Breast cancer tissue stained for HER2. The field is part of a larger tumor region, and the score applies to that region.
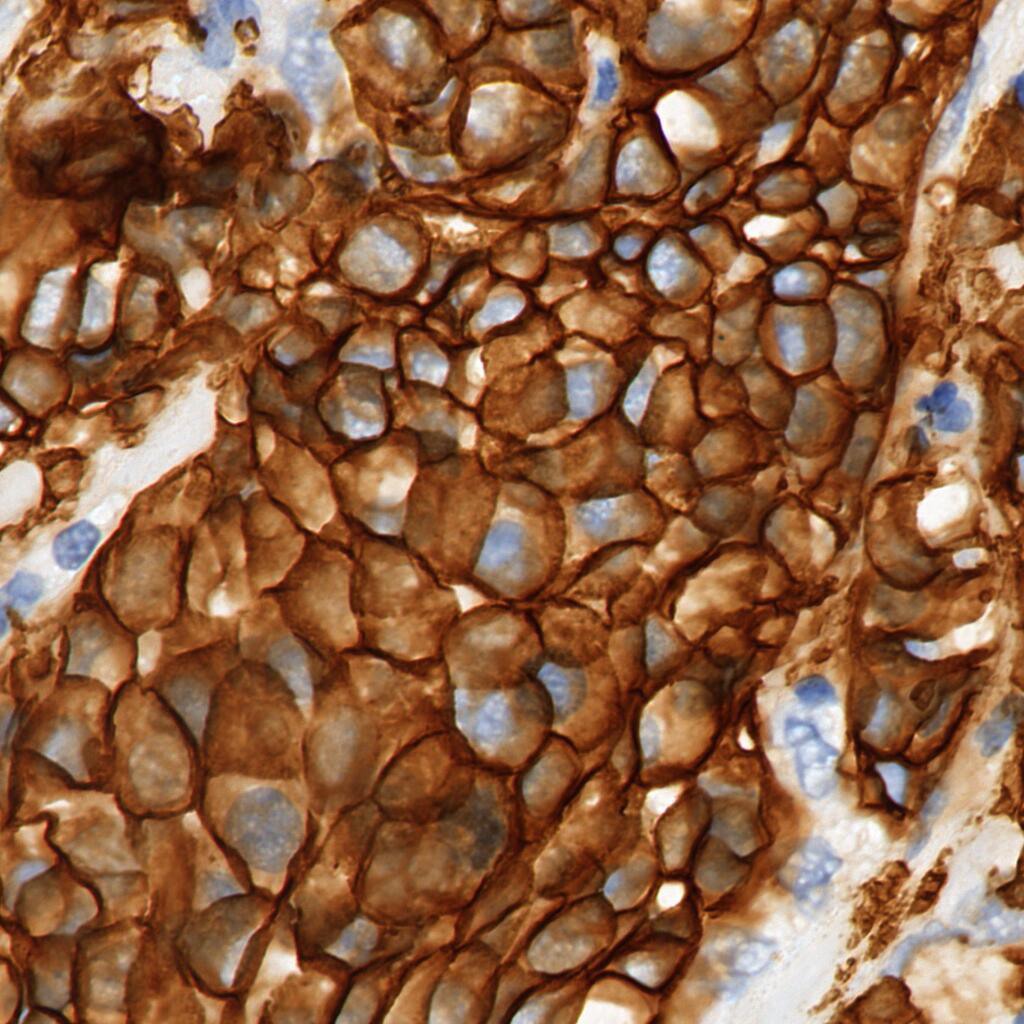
The region scores 3+, a score defined as strong, complete circumferential membrane staining in more than 10% of tumor cells. The result is positive. One field does not decide a patient's score, which is read over all tumor cells in the specimen.